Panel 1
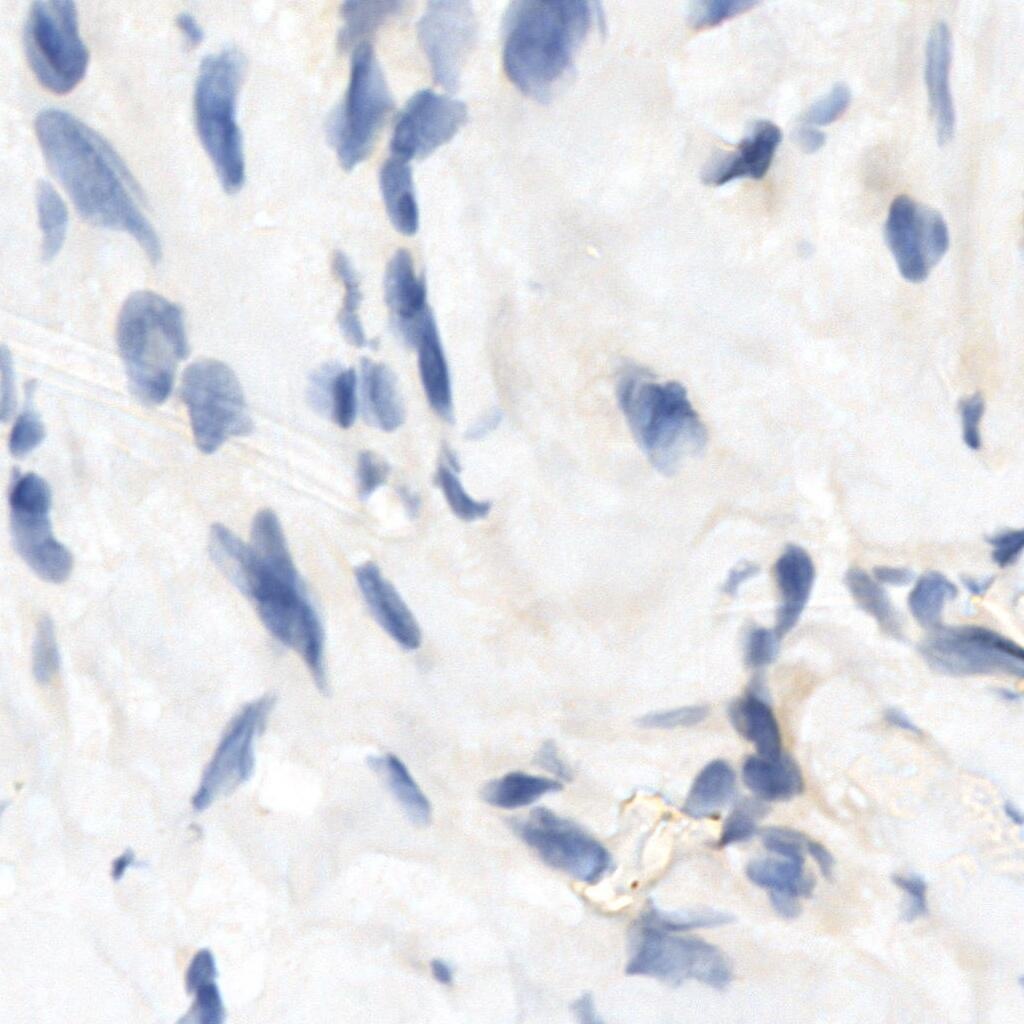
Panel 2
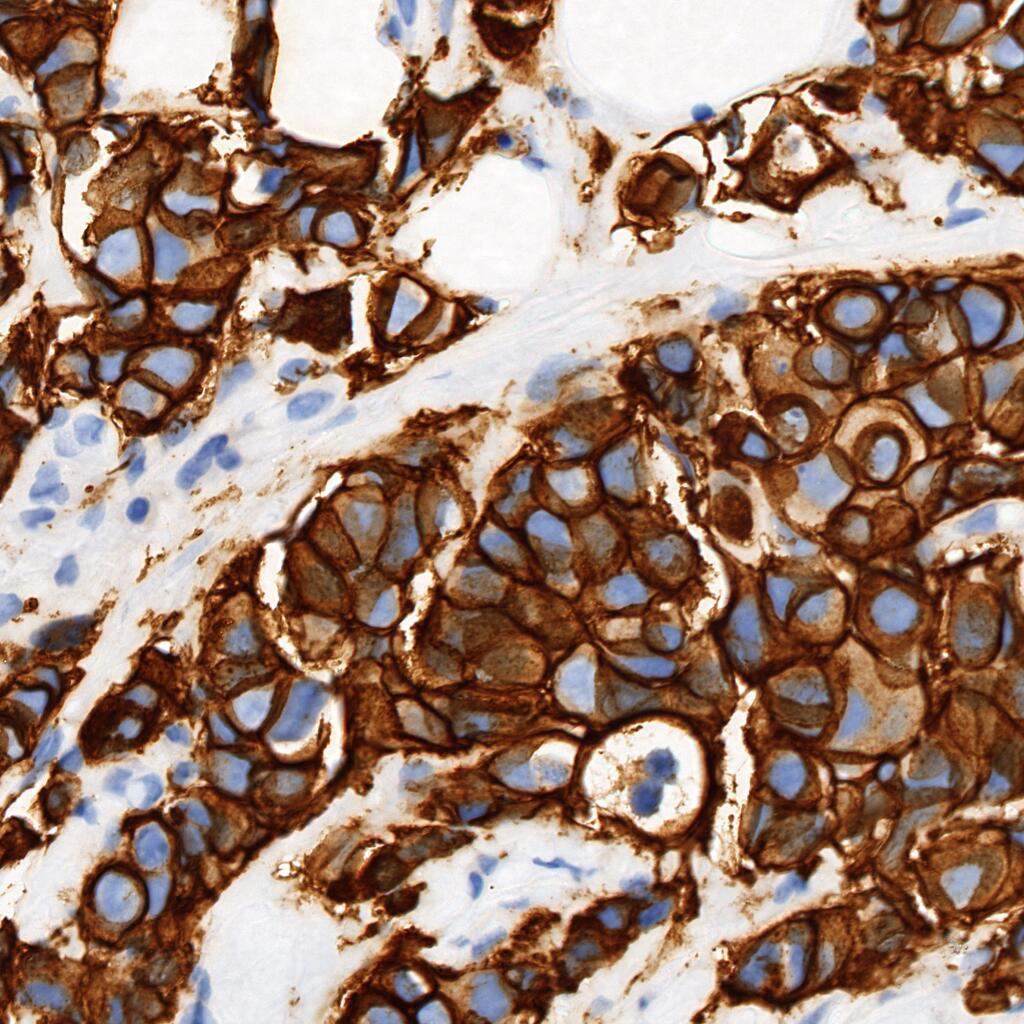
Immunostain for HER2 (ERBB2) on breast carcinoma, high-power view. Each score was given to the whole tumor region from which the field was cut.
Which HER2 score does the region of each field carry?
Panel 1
IHC score of the tumor region: 0 (negative).
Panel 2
The region scores 3+, which is positive.